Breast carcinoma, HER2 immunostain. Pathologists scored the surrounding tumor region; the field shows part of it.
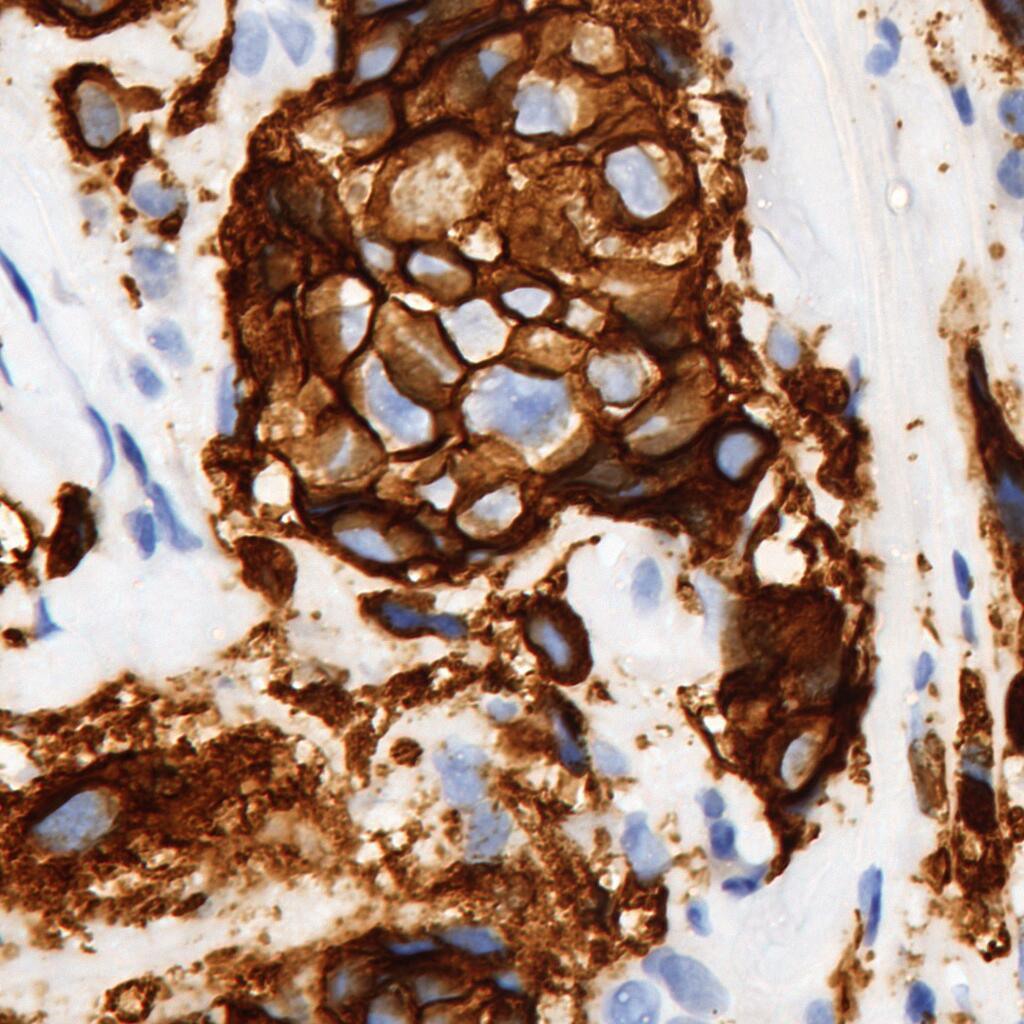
HER2 score of the region: 3+, positive. One field does not decide a patient's score, which is read over all tumor cells in the specimen.